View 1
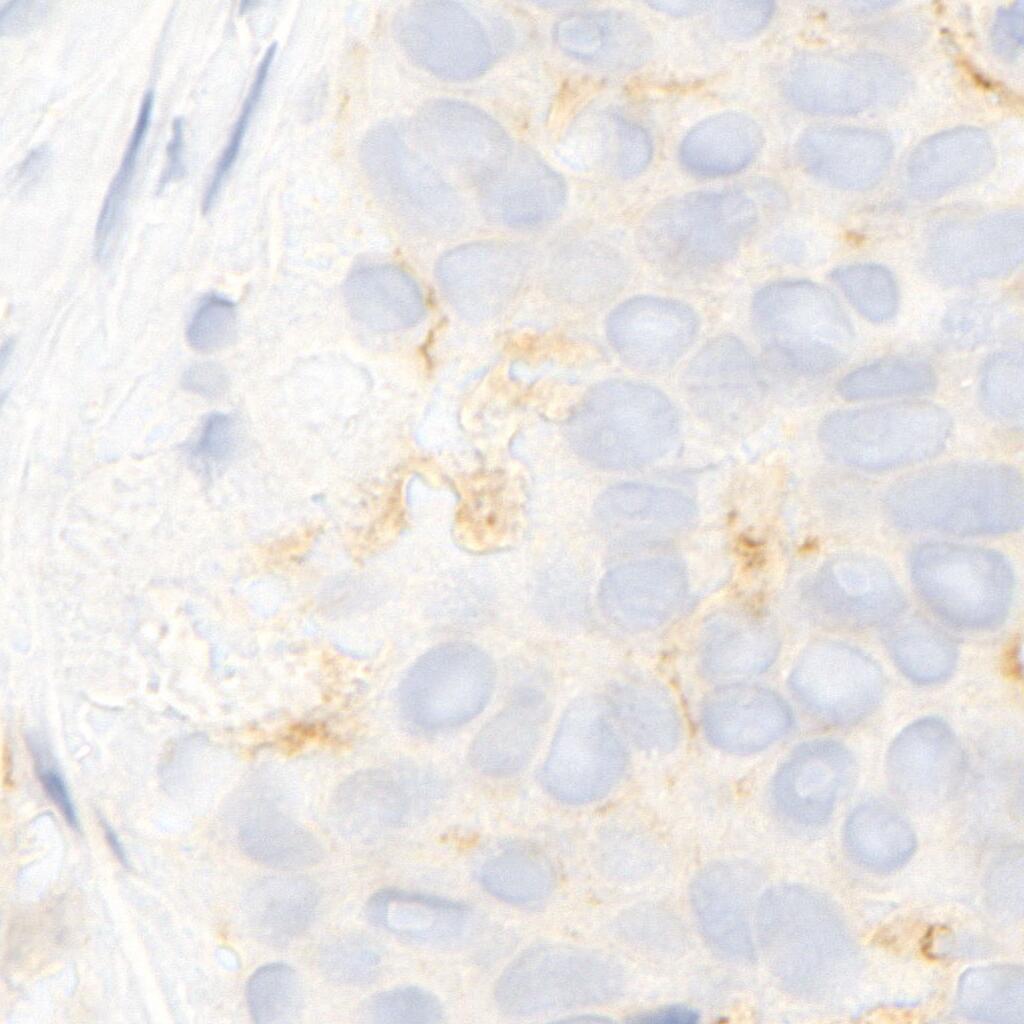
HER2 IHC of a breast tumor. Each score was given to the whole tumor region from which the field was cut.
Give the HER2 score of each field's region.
HER2 score of the region: 0, negative.
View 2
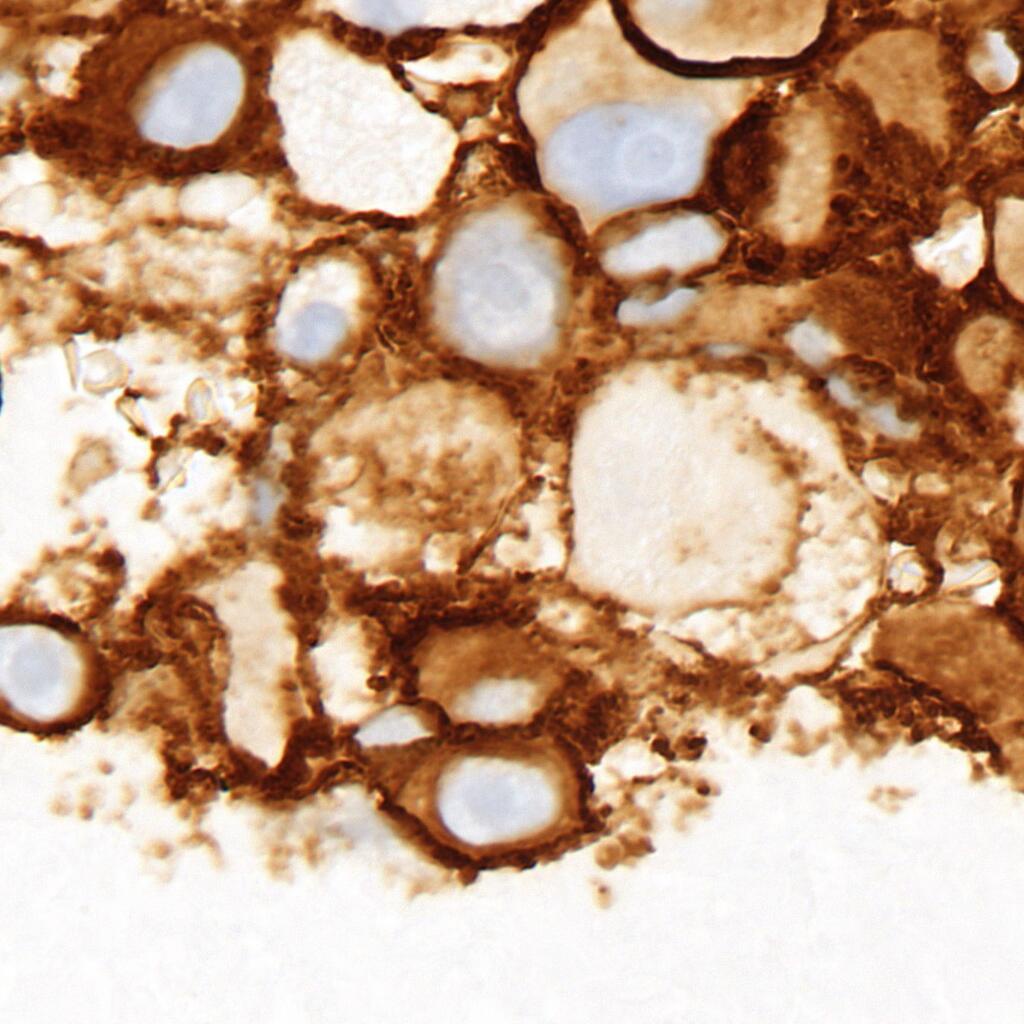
The region scores 3+, a score defined as strong, complete circumferential membrane staining in more than 10% of tumor cells. The result is positive.
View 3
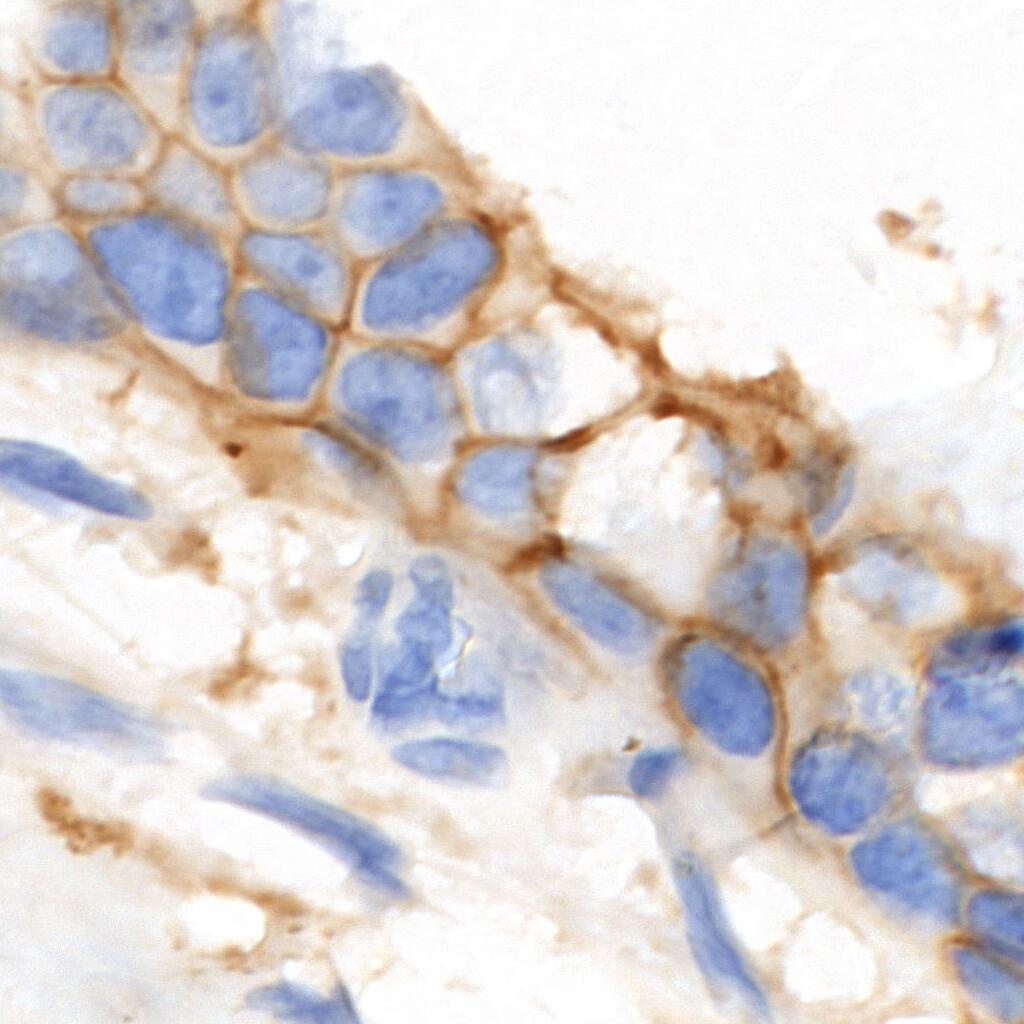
The region scores 2+, a score defined as weak to moderate circumferential membrane staining in over 10% of tumor cells. The result is equivocal.